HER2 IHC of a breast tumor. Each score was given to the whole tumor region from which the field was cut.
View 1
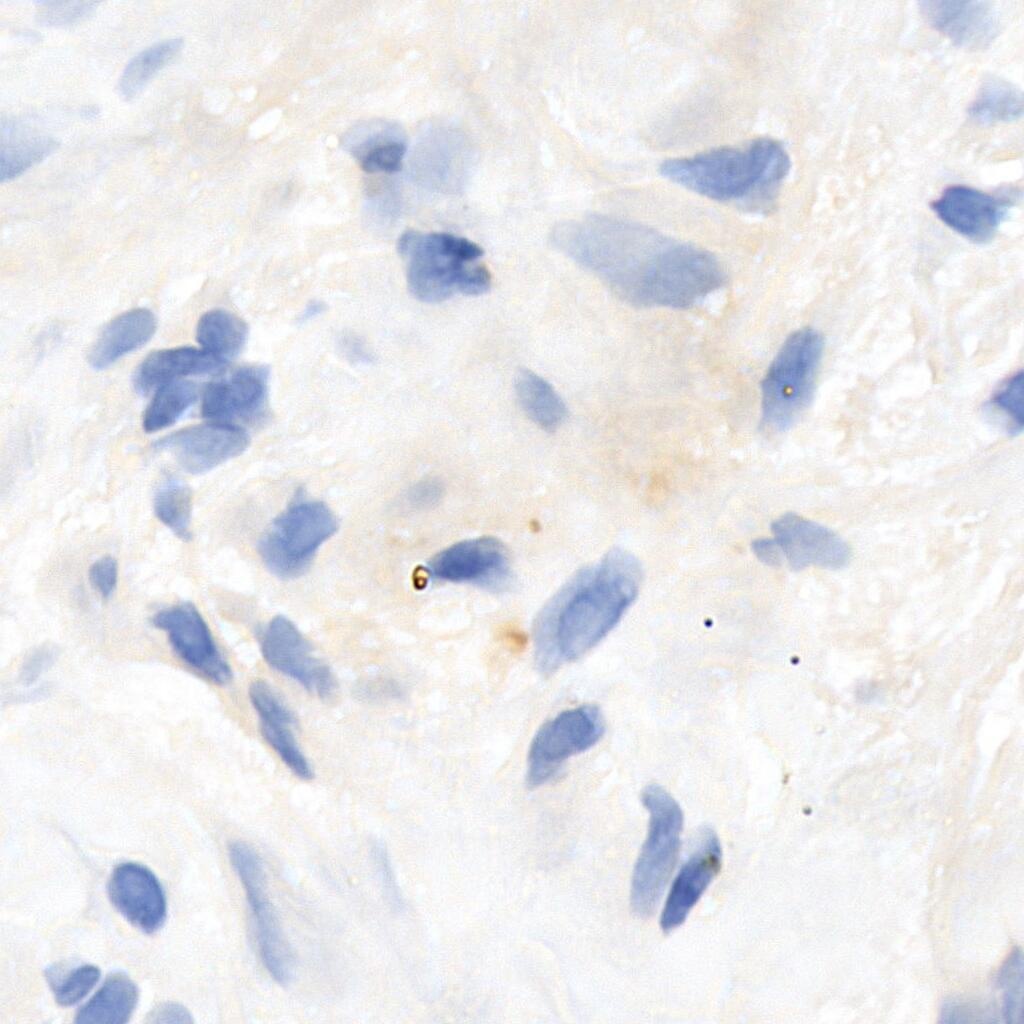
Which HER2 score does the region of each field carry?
The region scores 0, which is negative.
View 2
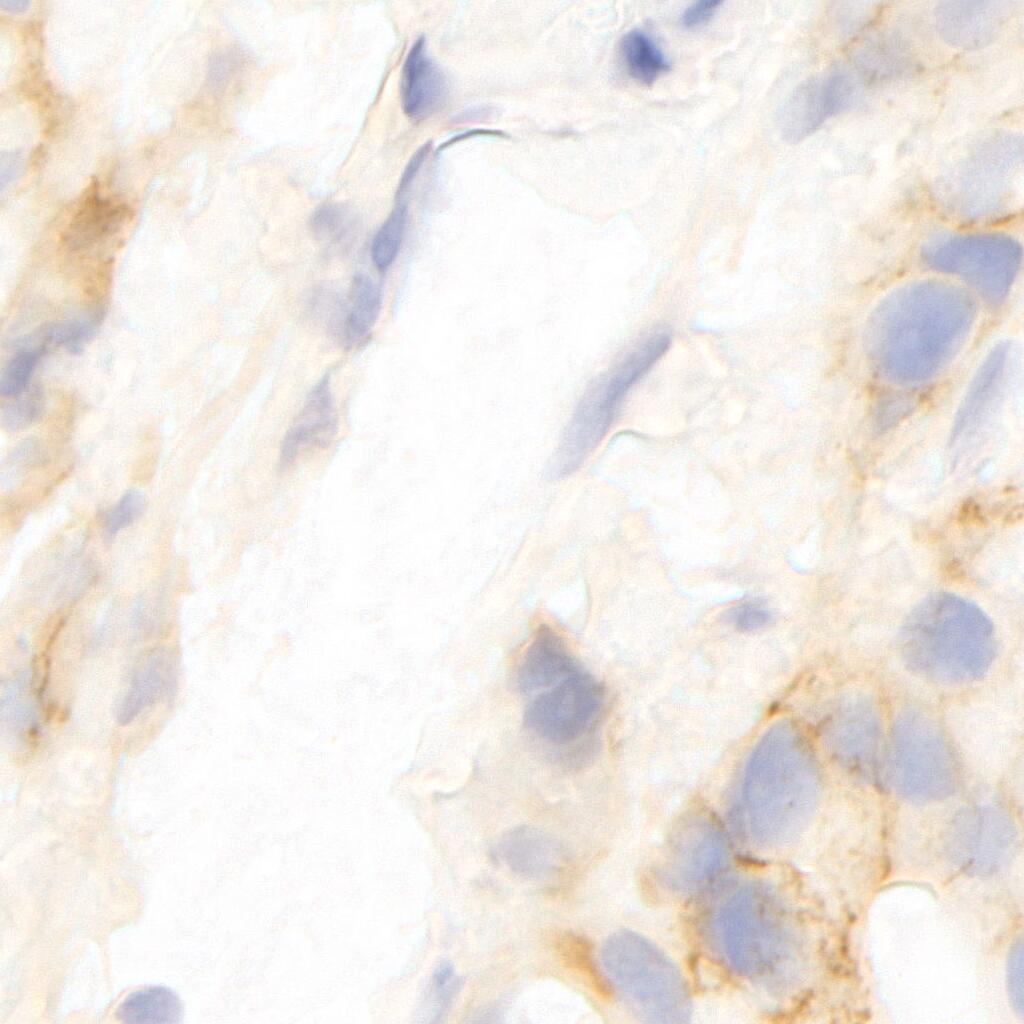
The region scores 1+, a score defined as faint or weak, incomplete membrane staining. The result is negative.
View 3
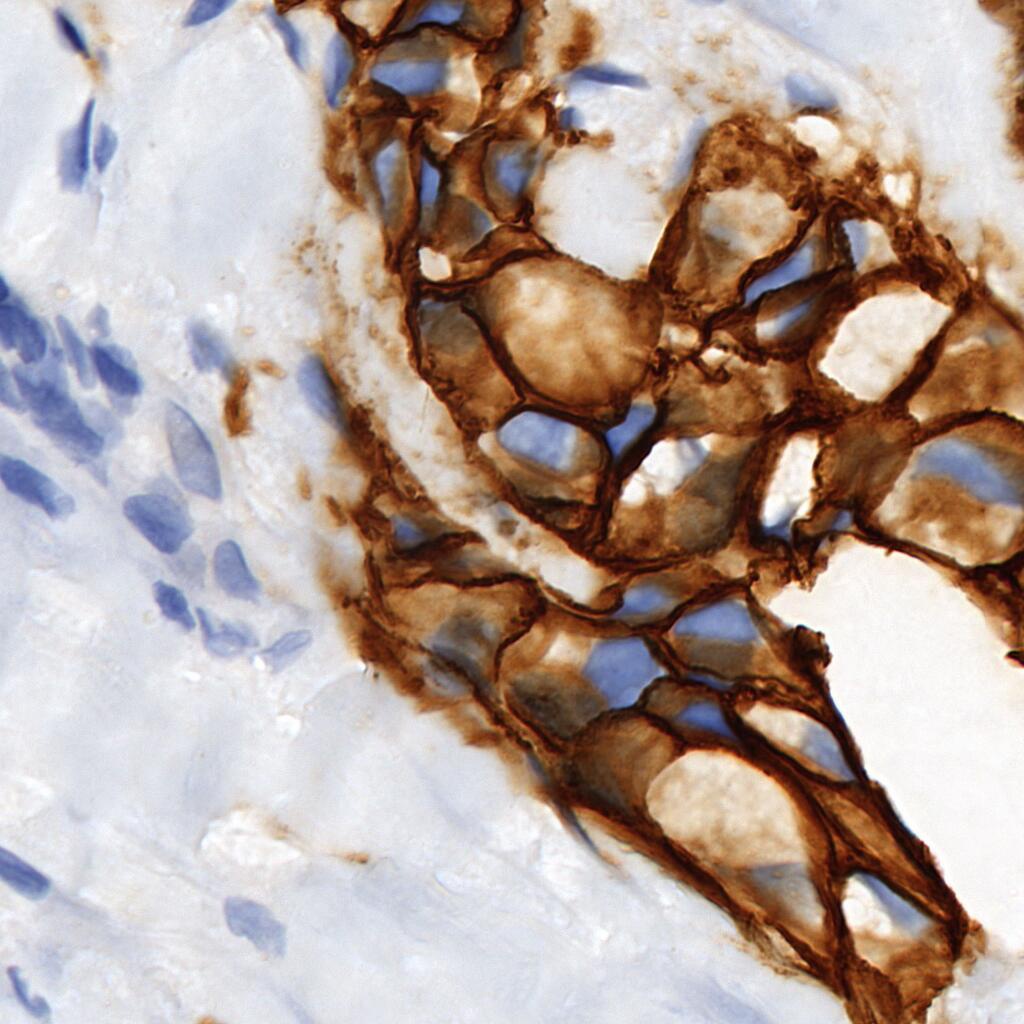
Region's HER2 IHC score: 3+ (positive).
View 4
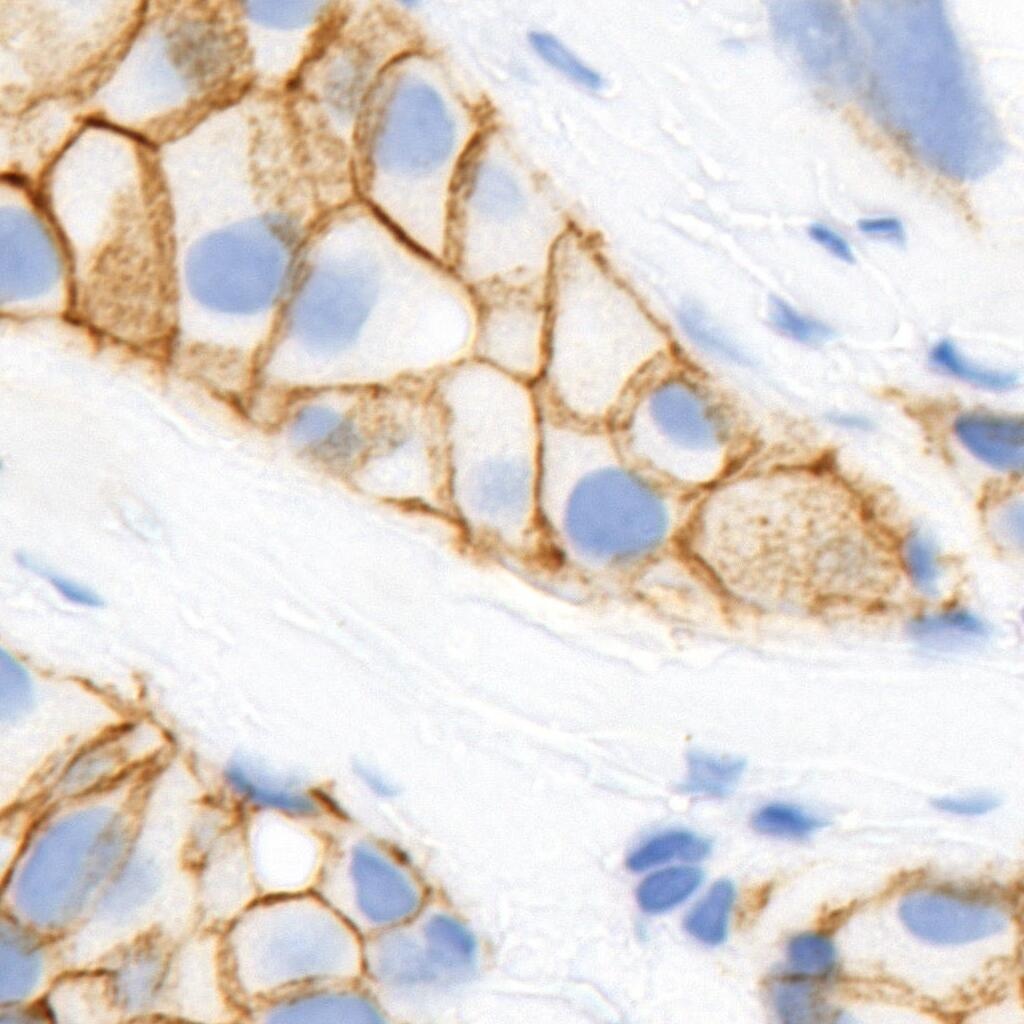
The region scores 2+, a score defined as weak to moderate complete membrane staining in more than 10% of tumor cells. The result is equivocal.